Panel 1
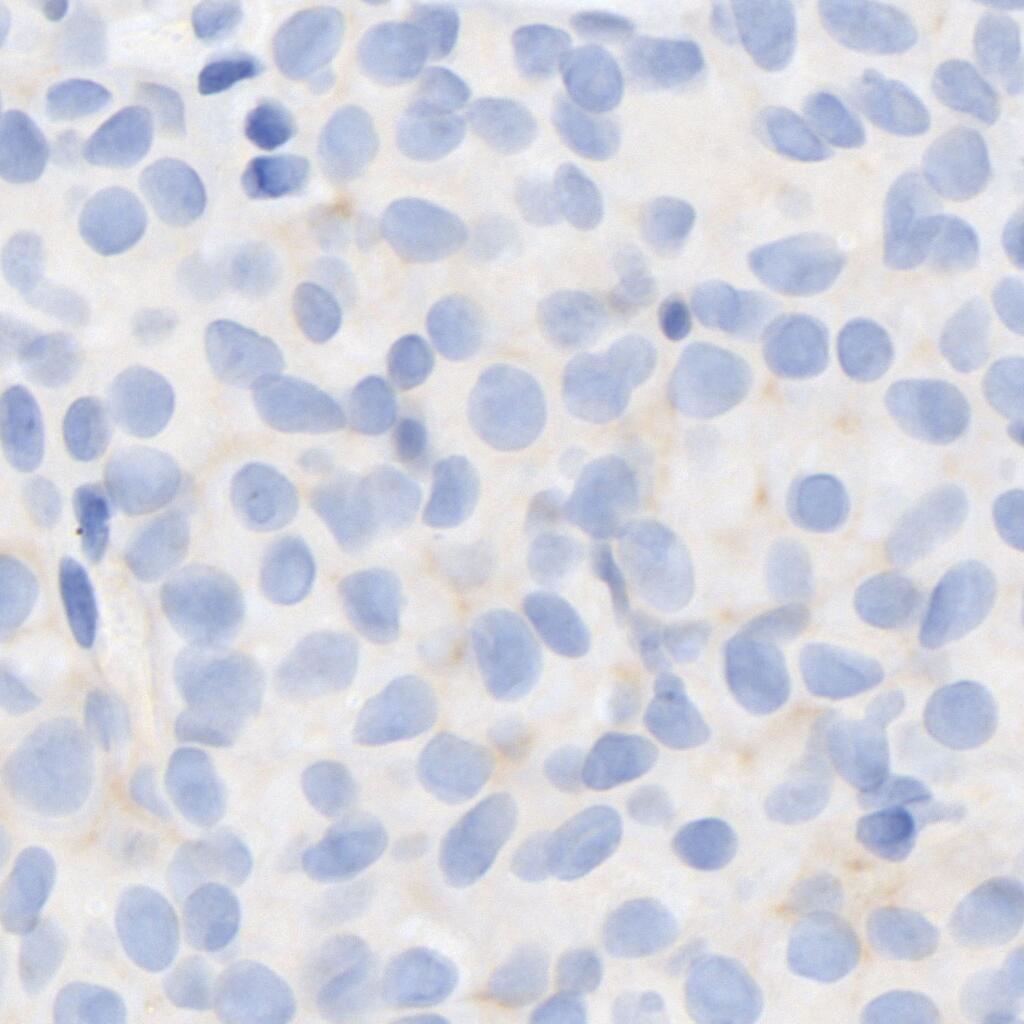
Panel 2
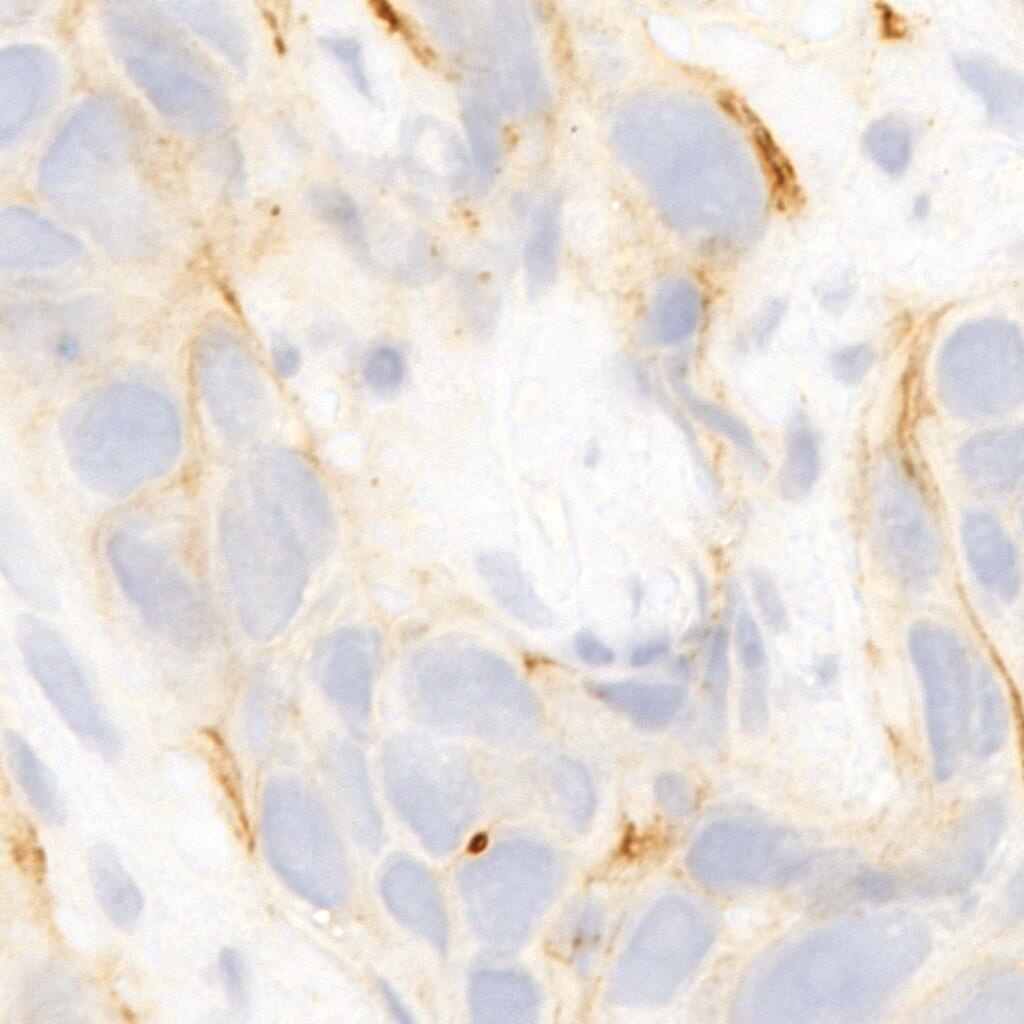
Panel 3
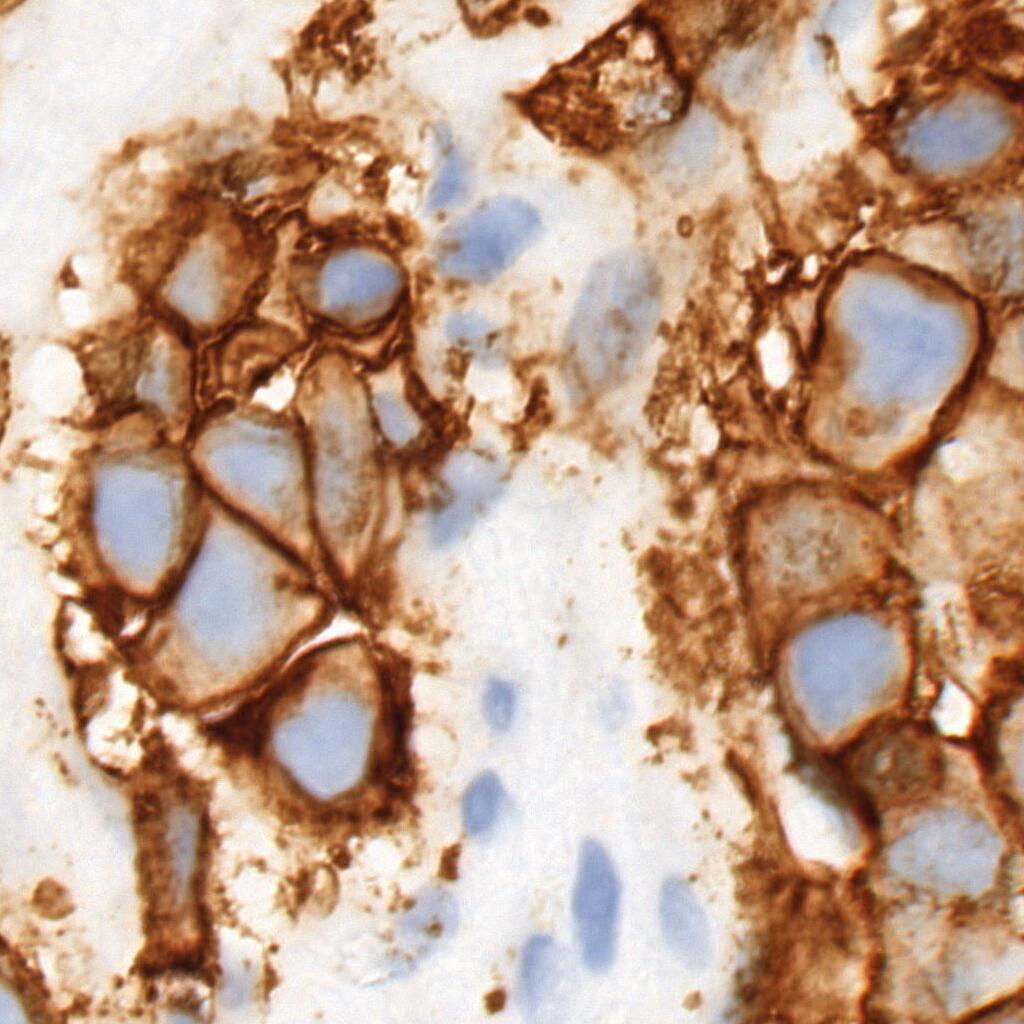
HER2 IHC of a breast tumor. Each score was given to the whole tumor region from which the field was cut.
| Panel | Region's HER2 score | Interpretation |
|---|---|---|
| 1 | 0 | negative |
| 2 | 1+ | negative |
| 3 | 3+ | positive |